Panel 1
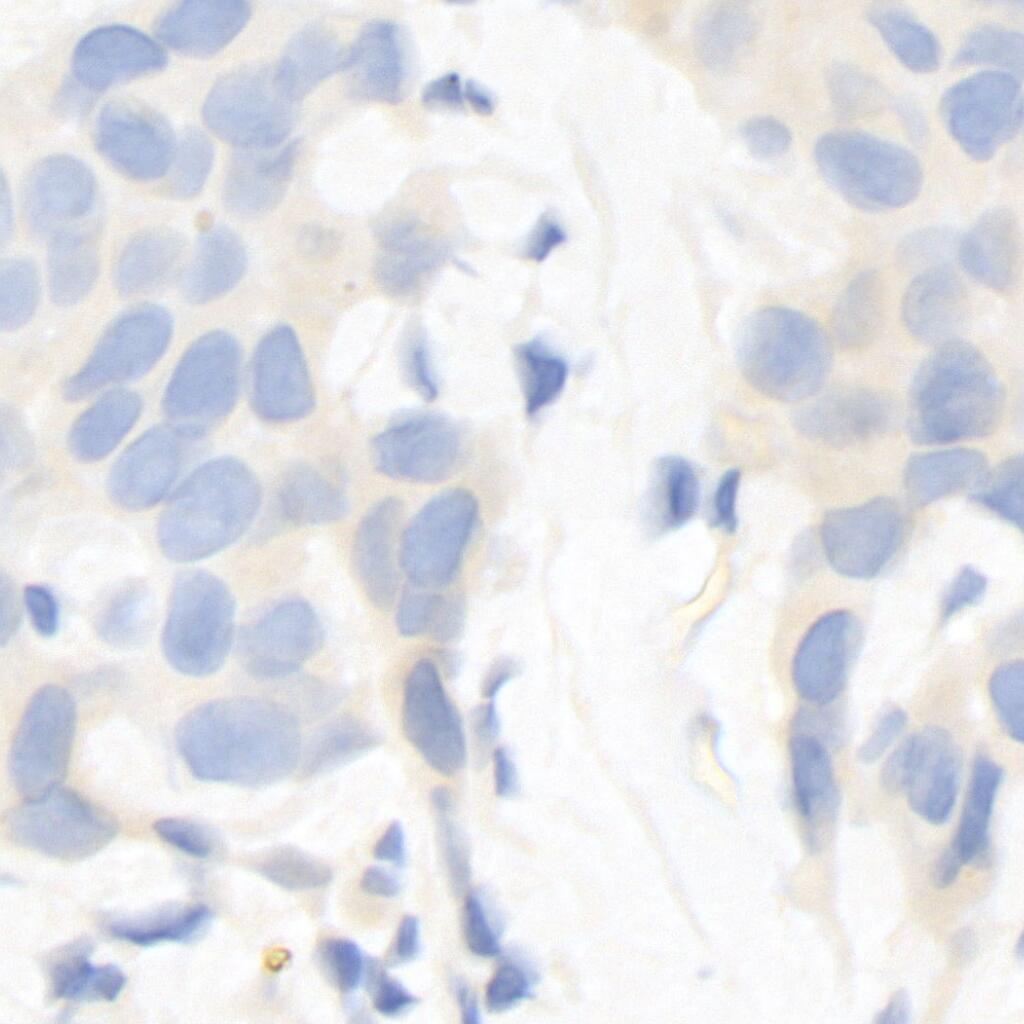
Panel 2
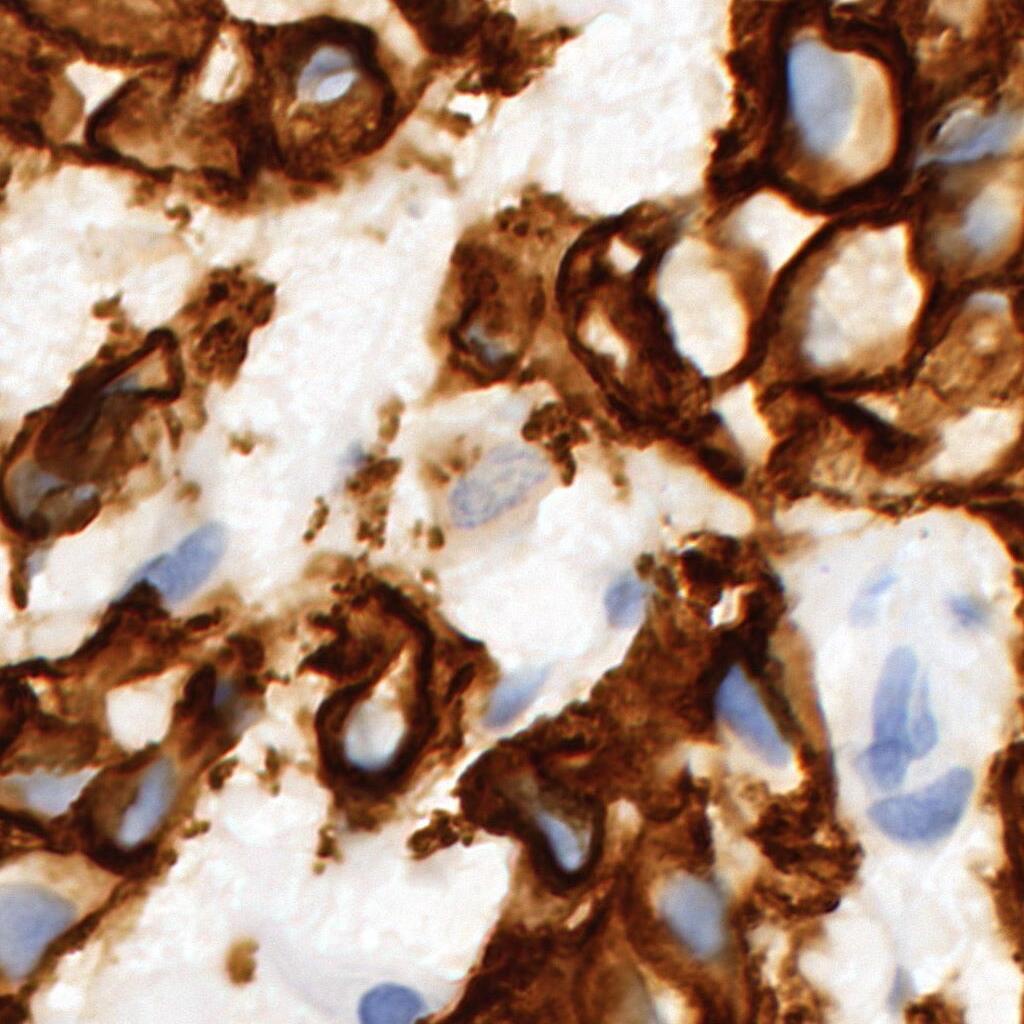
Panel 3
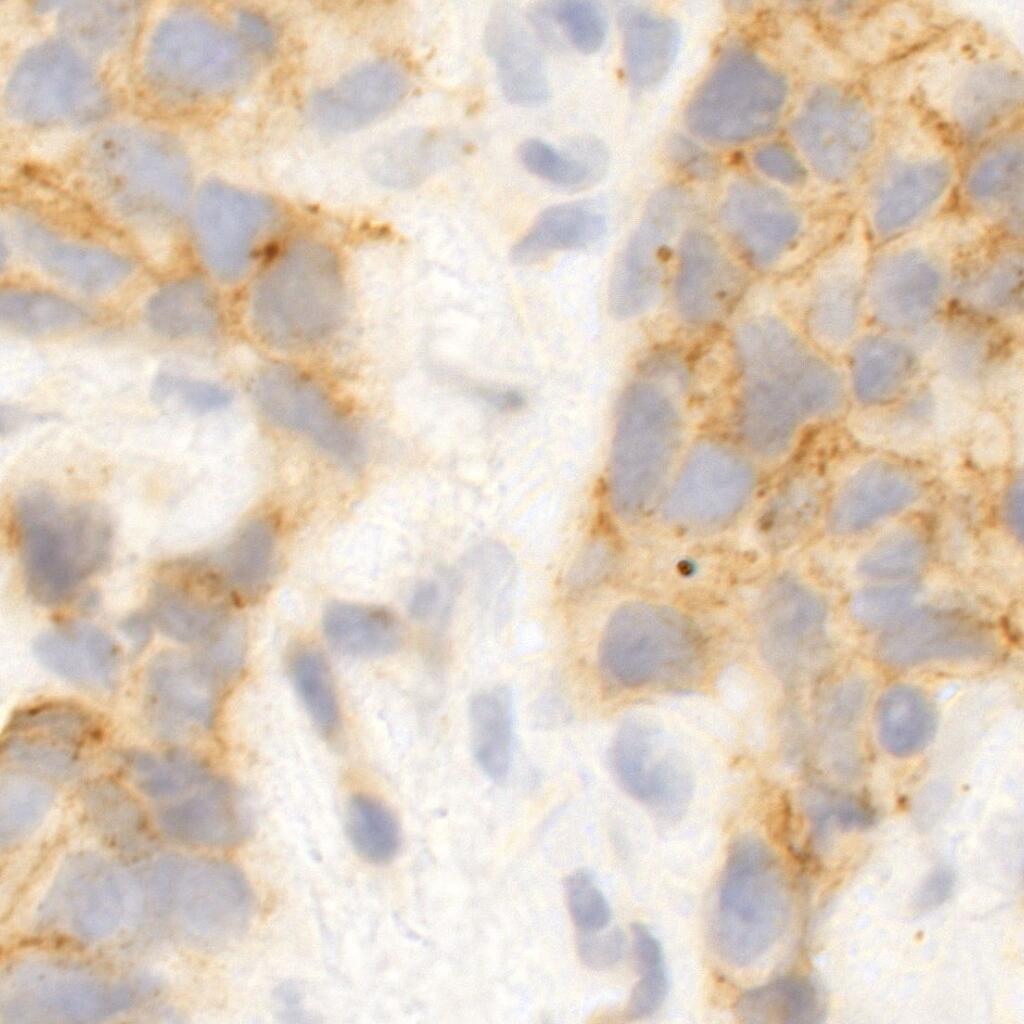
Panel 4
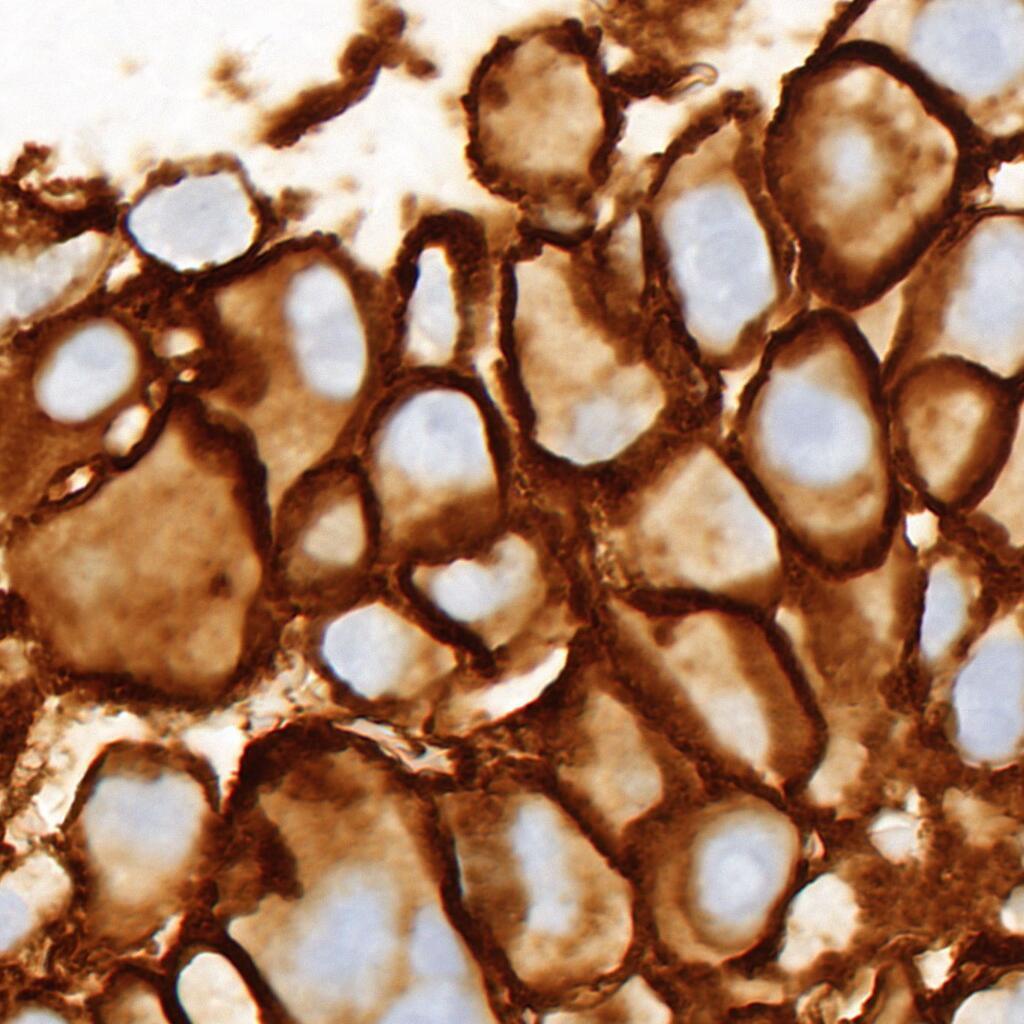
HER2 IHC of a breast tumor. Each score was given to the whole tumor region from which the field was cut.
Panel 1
IHC score of the tumor region: 0
Interpretation: negative
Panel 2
HER2 score of the region: 3+
Interpretation: positive
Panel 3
Region's HER2 IHC score: 1+
Interpretation: negative
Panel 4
Region's HER2 IHC score: 3+
Interpretation: positive